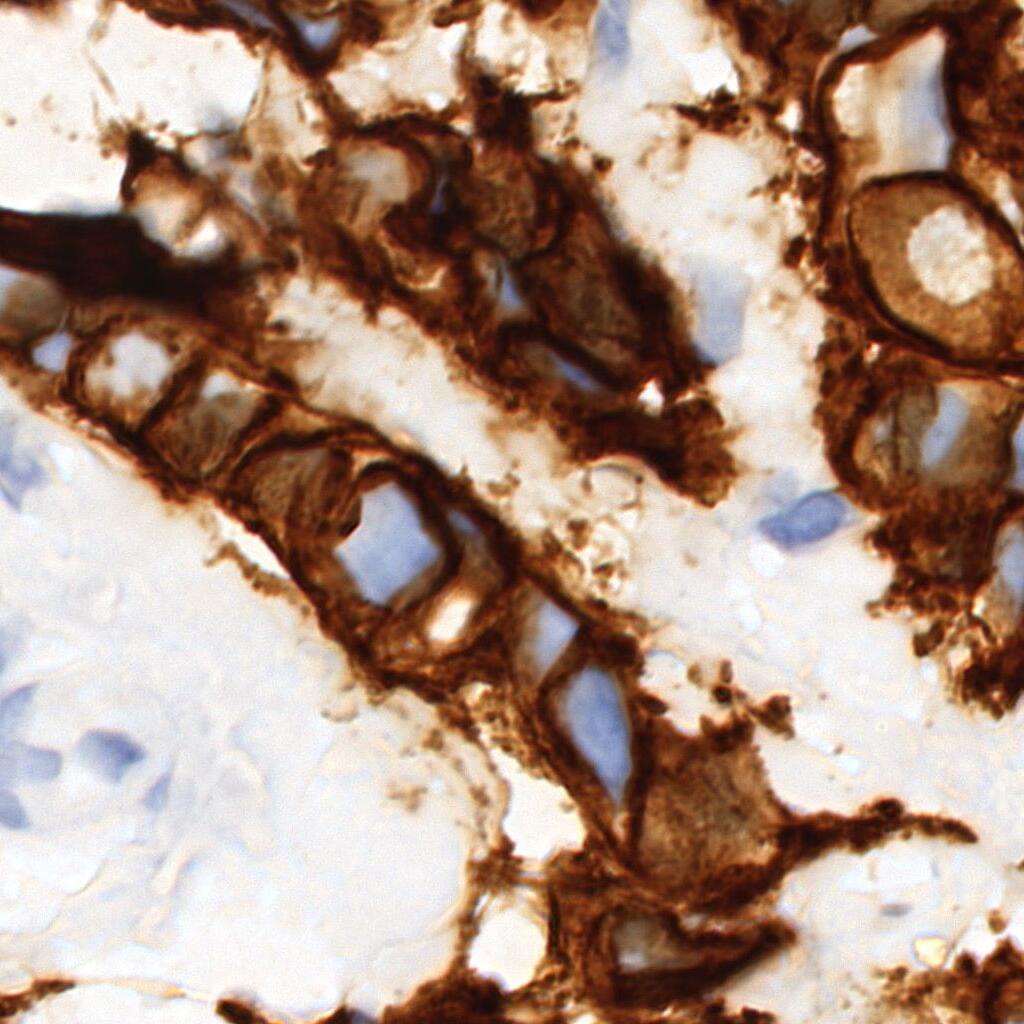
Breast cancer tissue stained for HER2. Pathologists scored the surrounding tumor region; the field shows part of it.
IHC score of the tumor region: 3+
Interpretation: positive